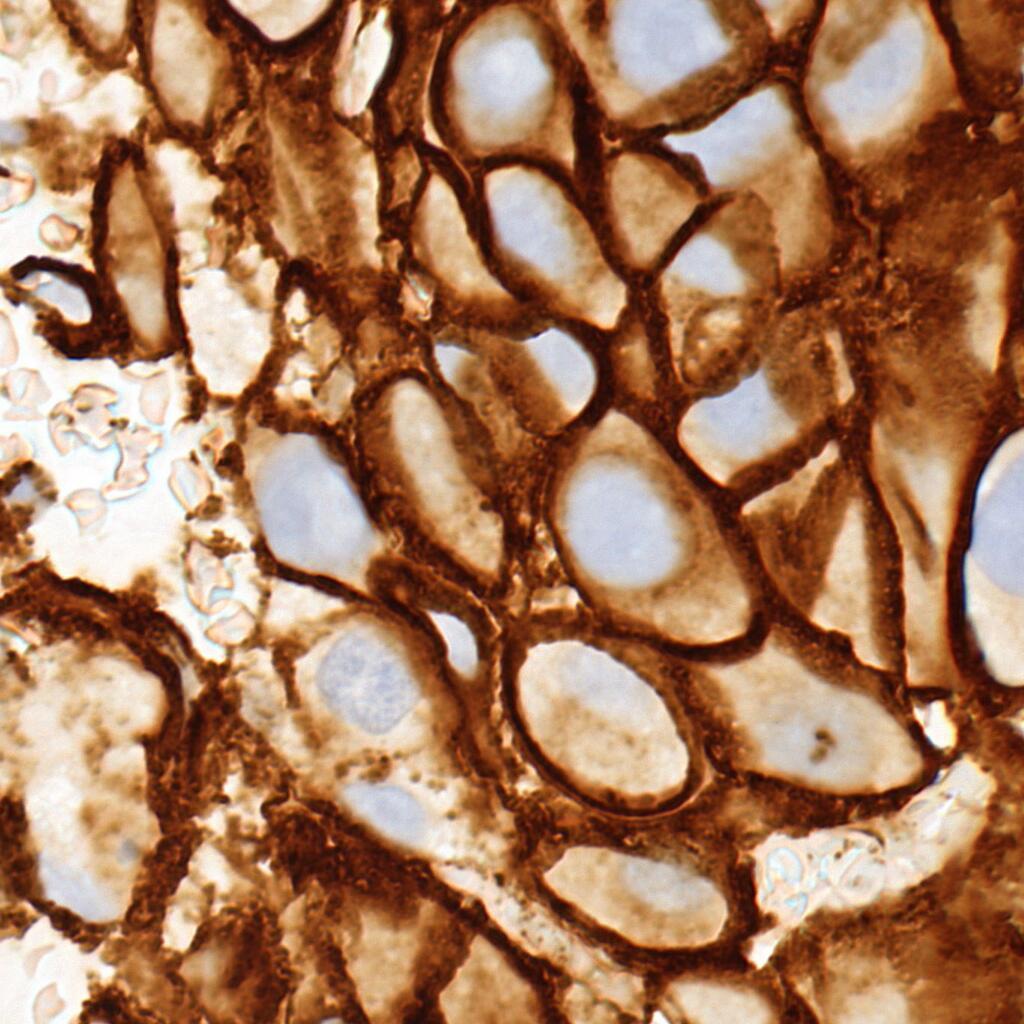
Immunostain for HER2 (ERBB2) on breast carcinoma, high-power view.
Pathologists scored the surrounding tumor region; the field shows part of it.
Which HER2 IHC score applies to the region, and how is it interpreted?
The region scores 3+, which is positive.